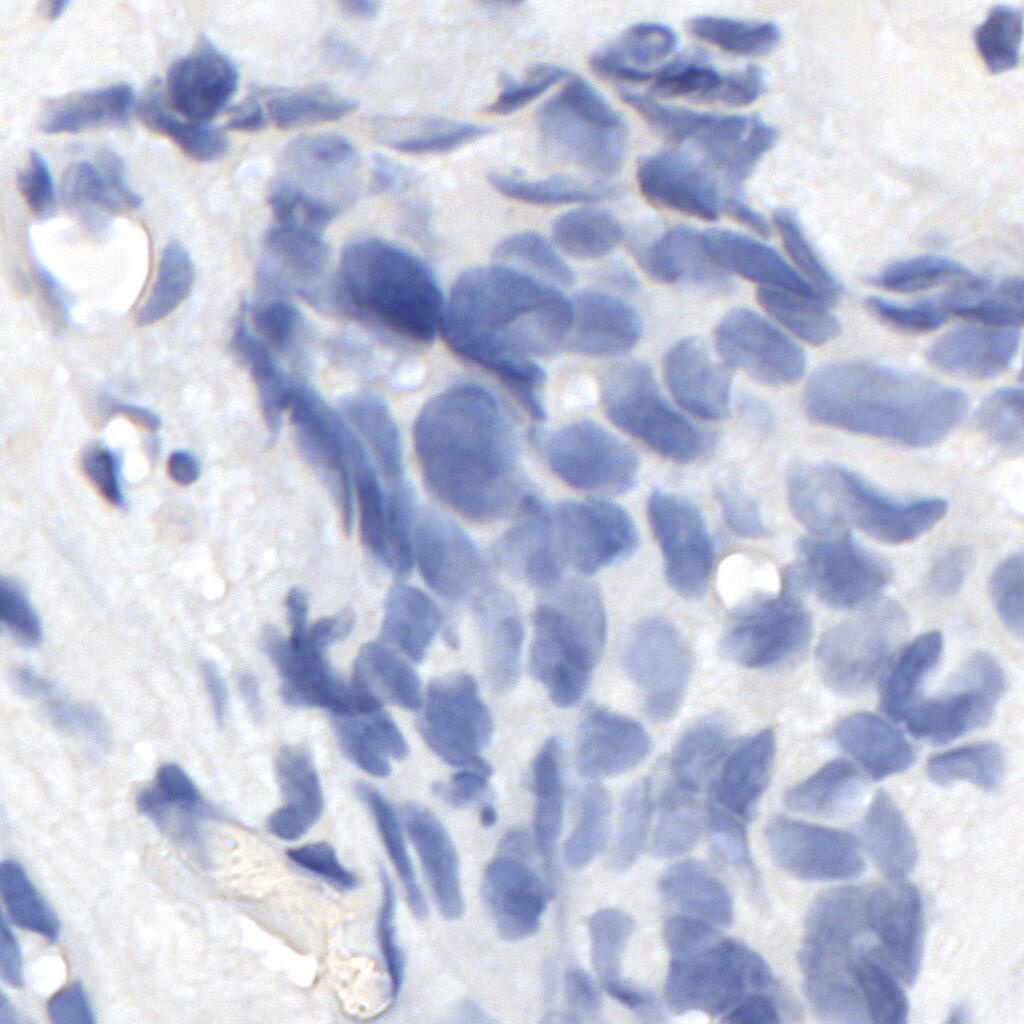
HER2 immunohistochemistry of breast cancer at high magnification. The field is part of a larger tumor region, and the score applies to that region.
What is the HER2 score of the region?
The region scores 0, which is negative.